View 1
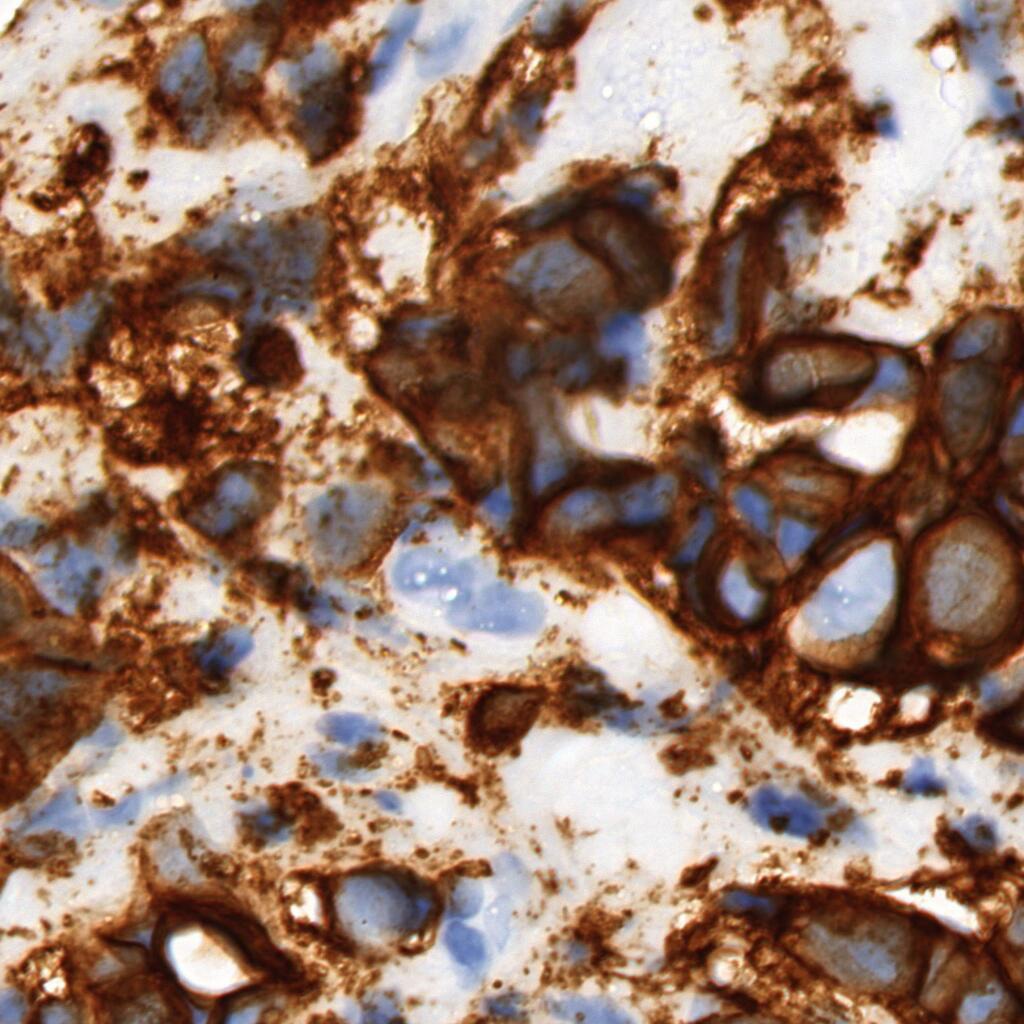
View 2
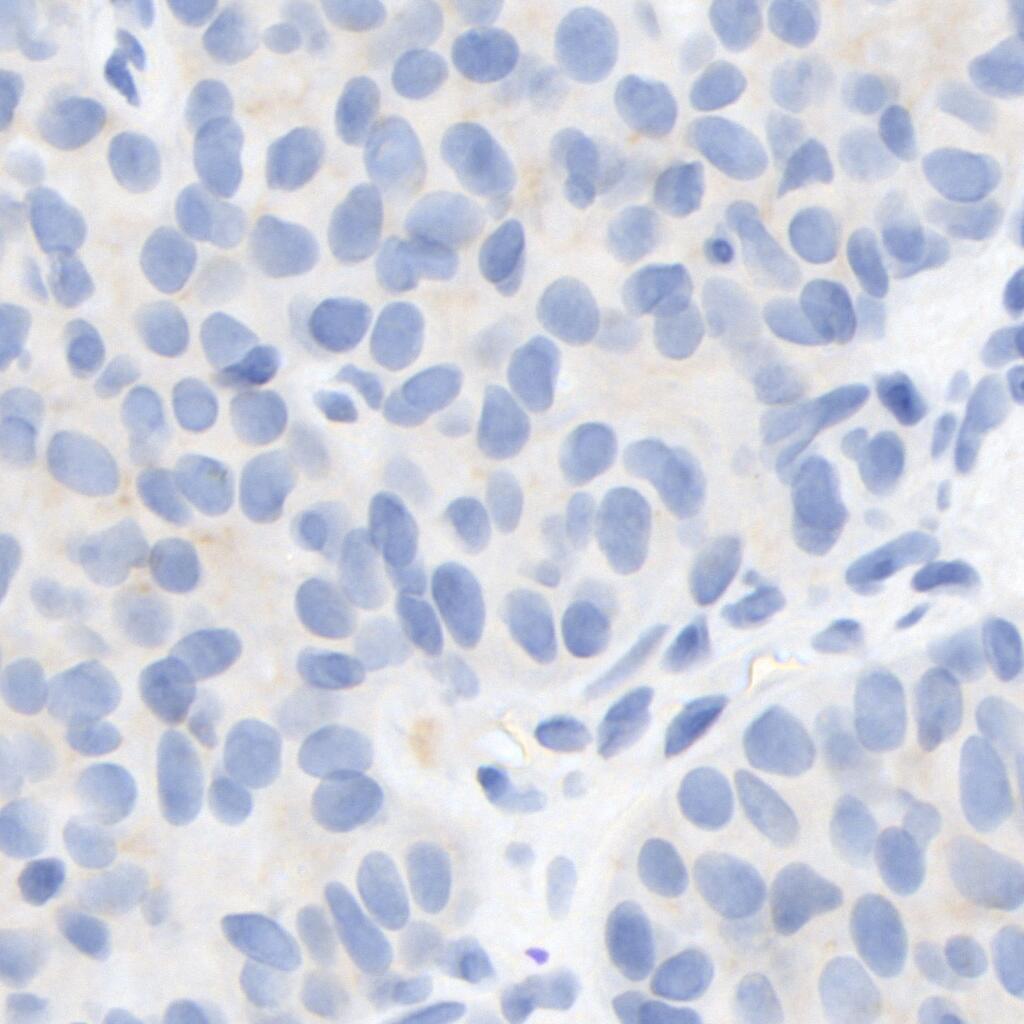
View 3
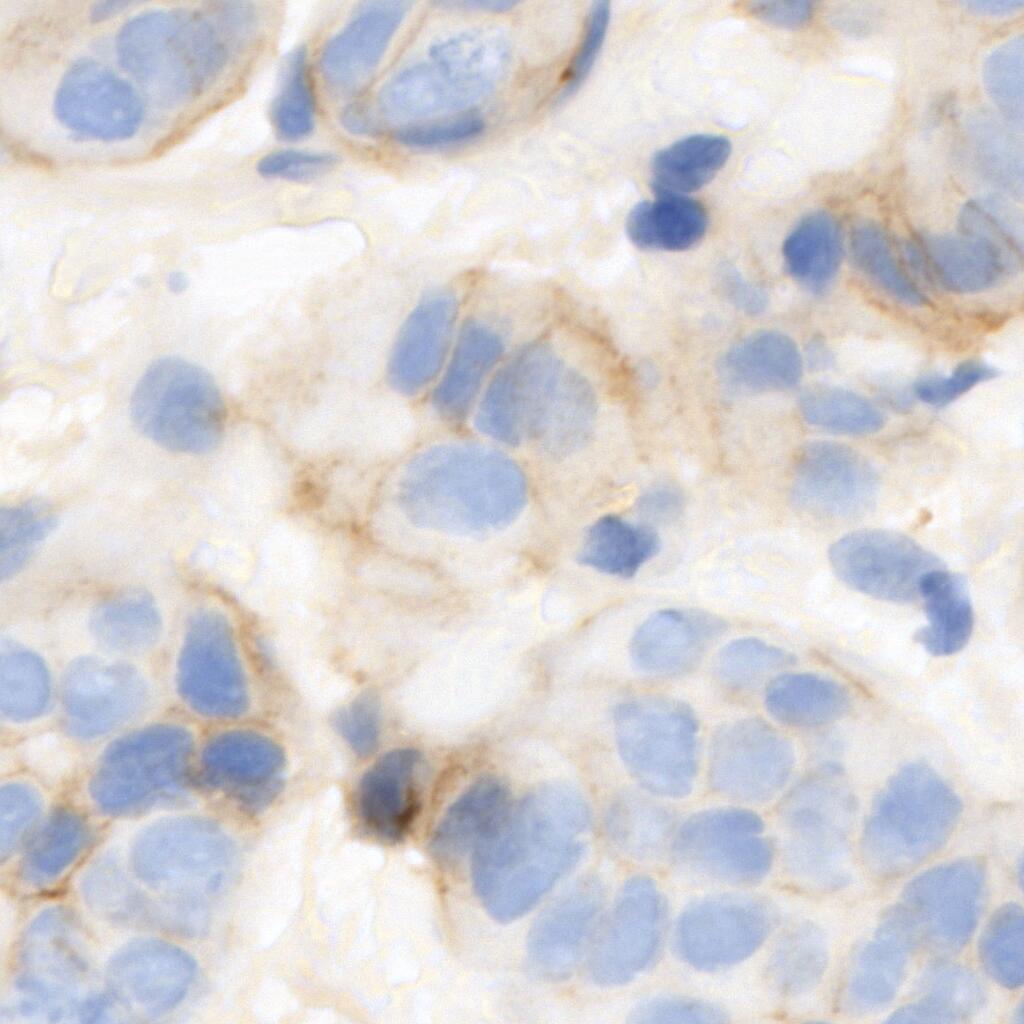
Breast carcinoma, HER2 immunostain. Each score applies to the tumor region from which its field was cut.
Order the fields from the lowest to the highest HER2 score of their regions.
View 2 (0), View 3 (1+), View 1 (3+).
View 1: positive.
View 2: negative.
View 3: negative.